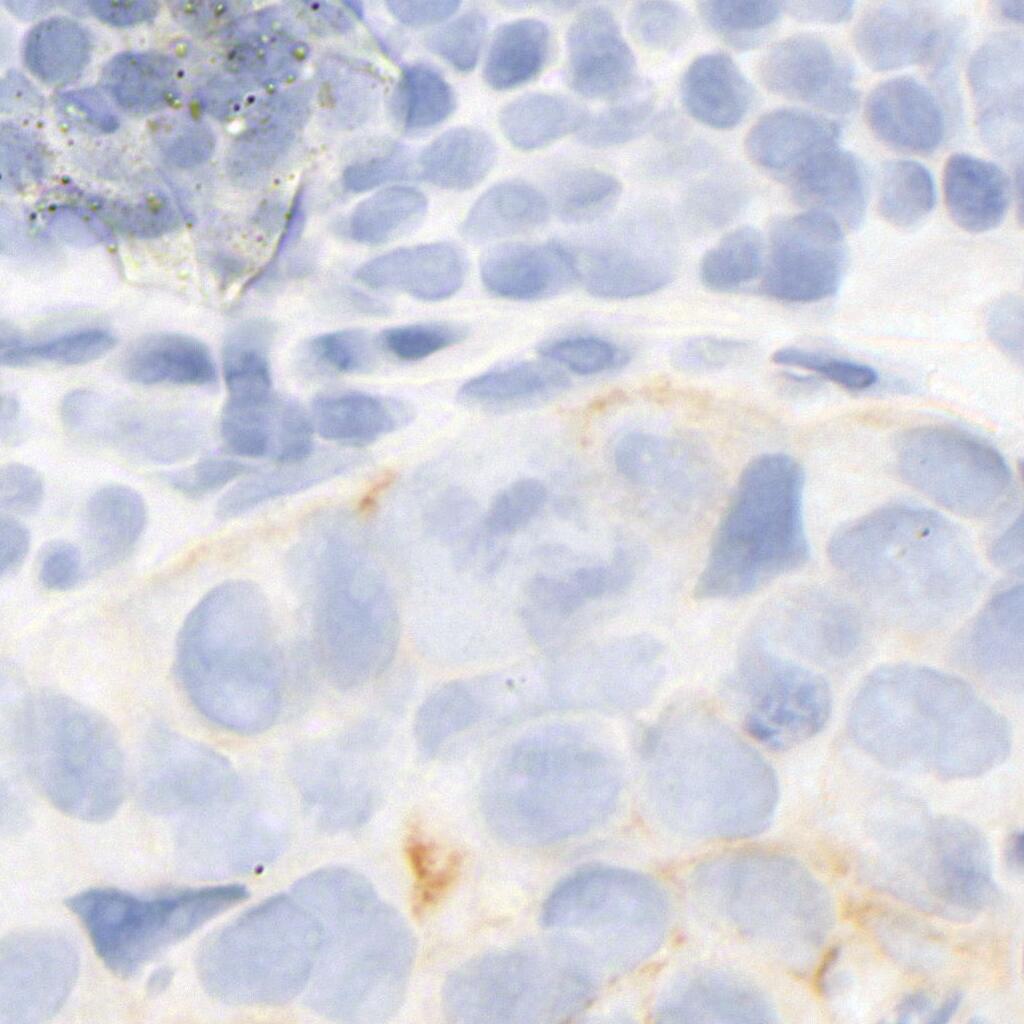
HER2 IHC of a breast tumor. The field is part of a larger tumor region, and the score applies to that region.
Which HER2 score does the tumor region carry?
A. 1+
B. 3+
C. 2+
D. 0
D. 0